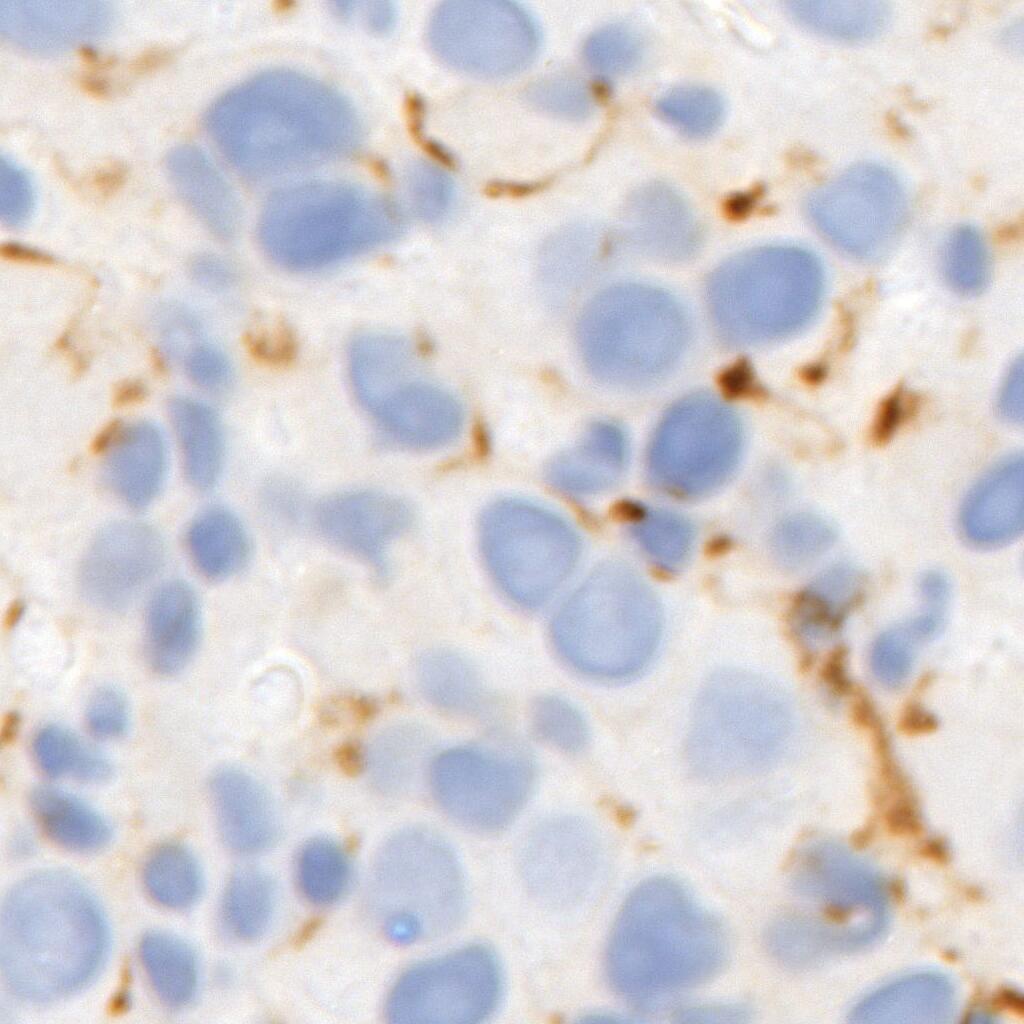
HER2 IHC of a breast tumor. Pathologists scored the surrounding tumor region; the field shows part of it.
The region scores 1+, a score defined as faint or weak, incomplete membrane staining. The result is negative.